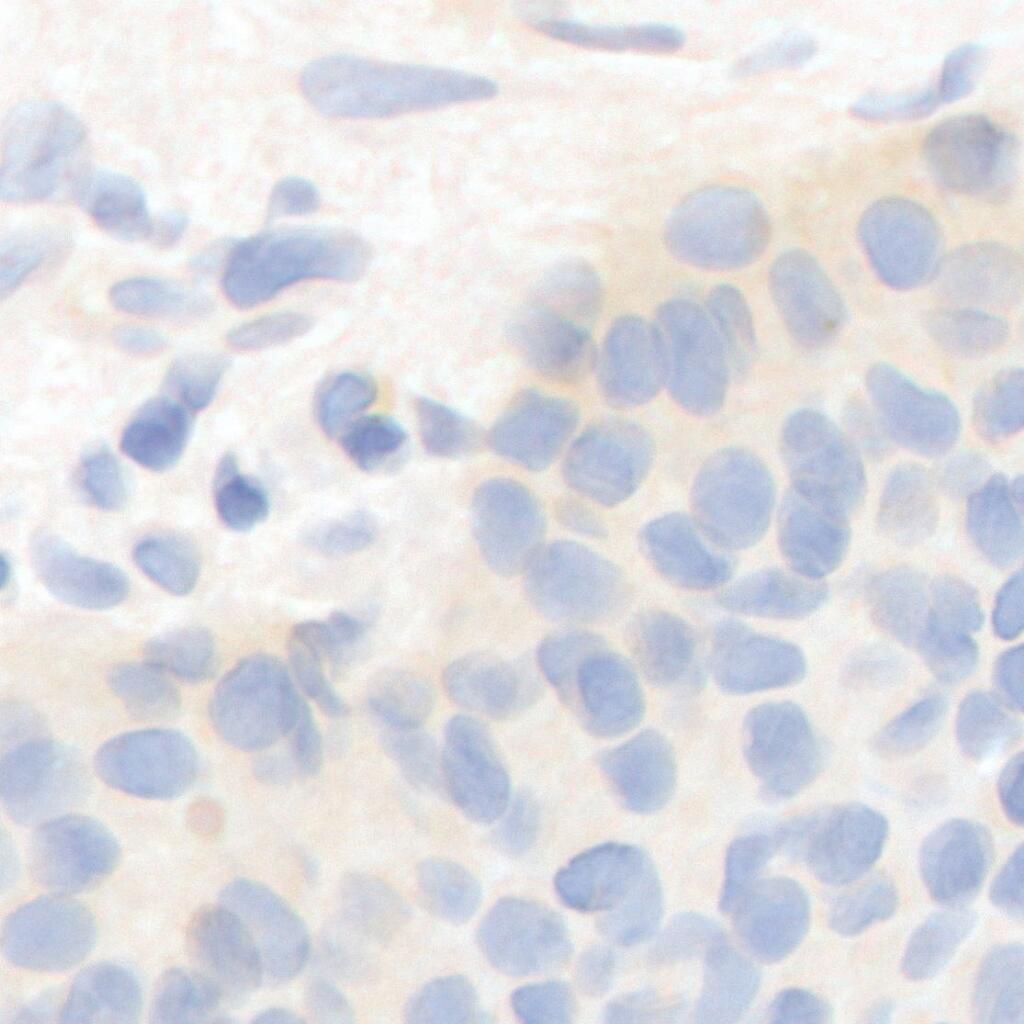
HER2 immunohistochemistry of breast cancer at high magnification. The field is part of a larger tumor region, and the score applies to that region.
HER2 score of the region: 0
Interpretation: negative